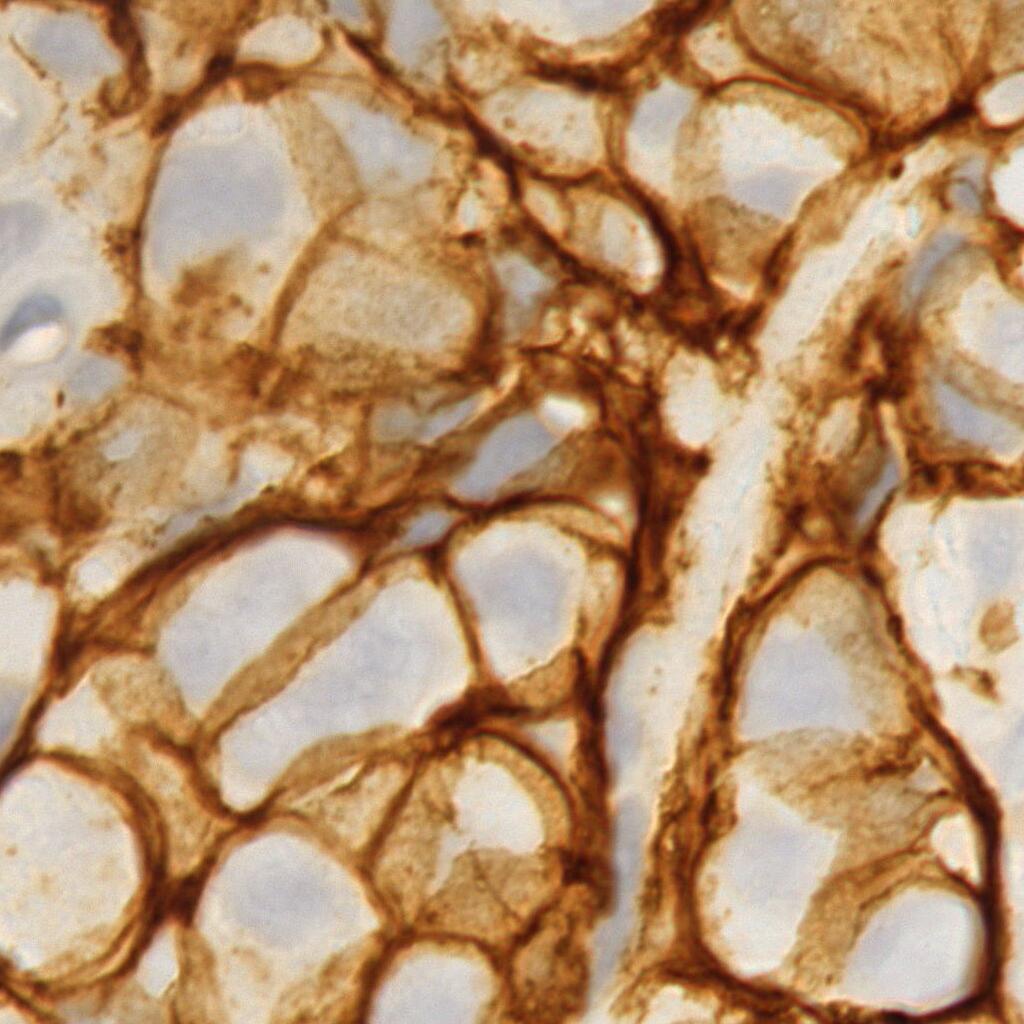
HER2 IHC of a breast tumor.
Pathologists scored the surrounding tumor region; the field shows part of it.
HER2 score of the region: 3+, positive. This score means strong, complete circumferential membrane staining in more than 10% of tumor cells. One field does not decide a patient's score, which is read over all tumor cells in the specimen.